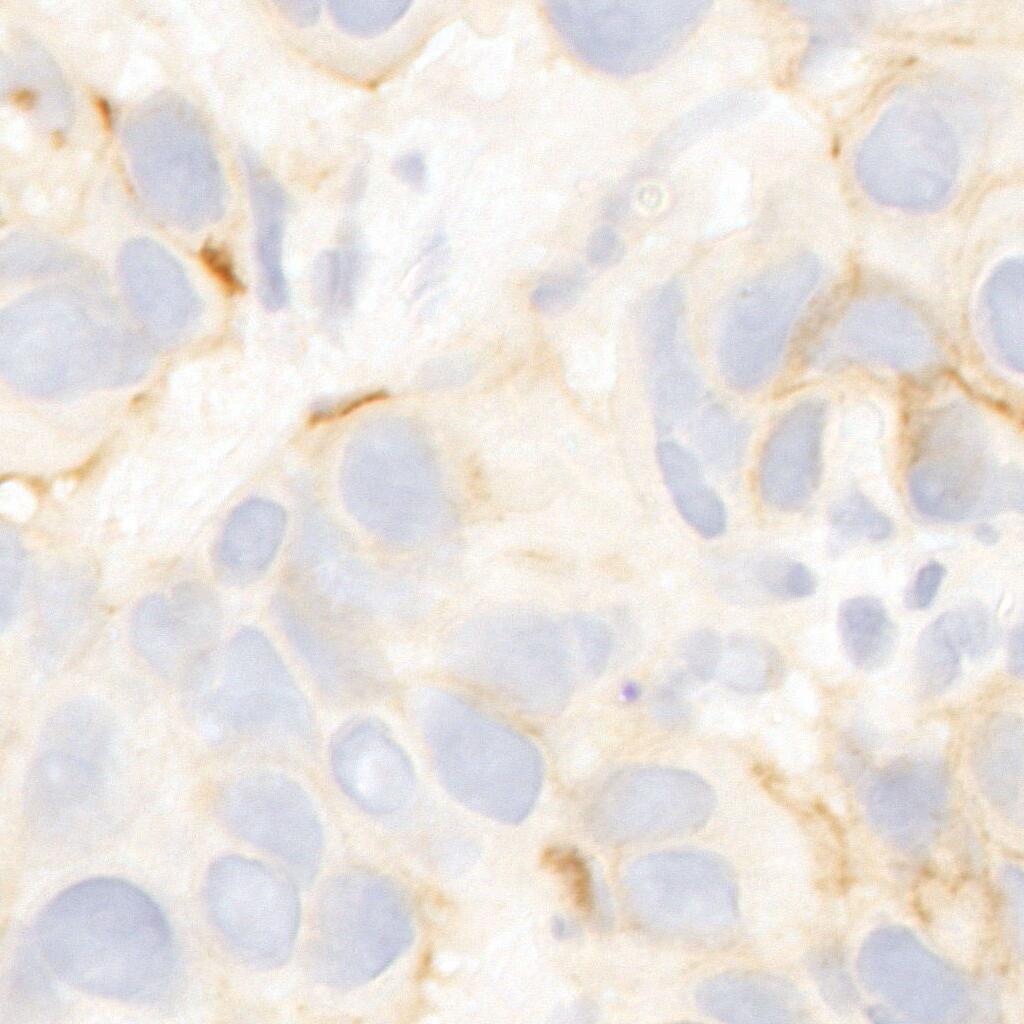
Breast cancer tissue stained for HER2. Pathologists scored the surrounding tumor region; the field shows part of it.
The region scores 1+, which is negative.